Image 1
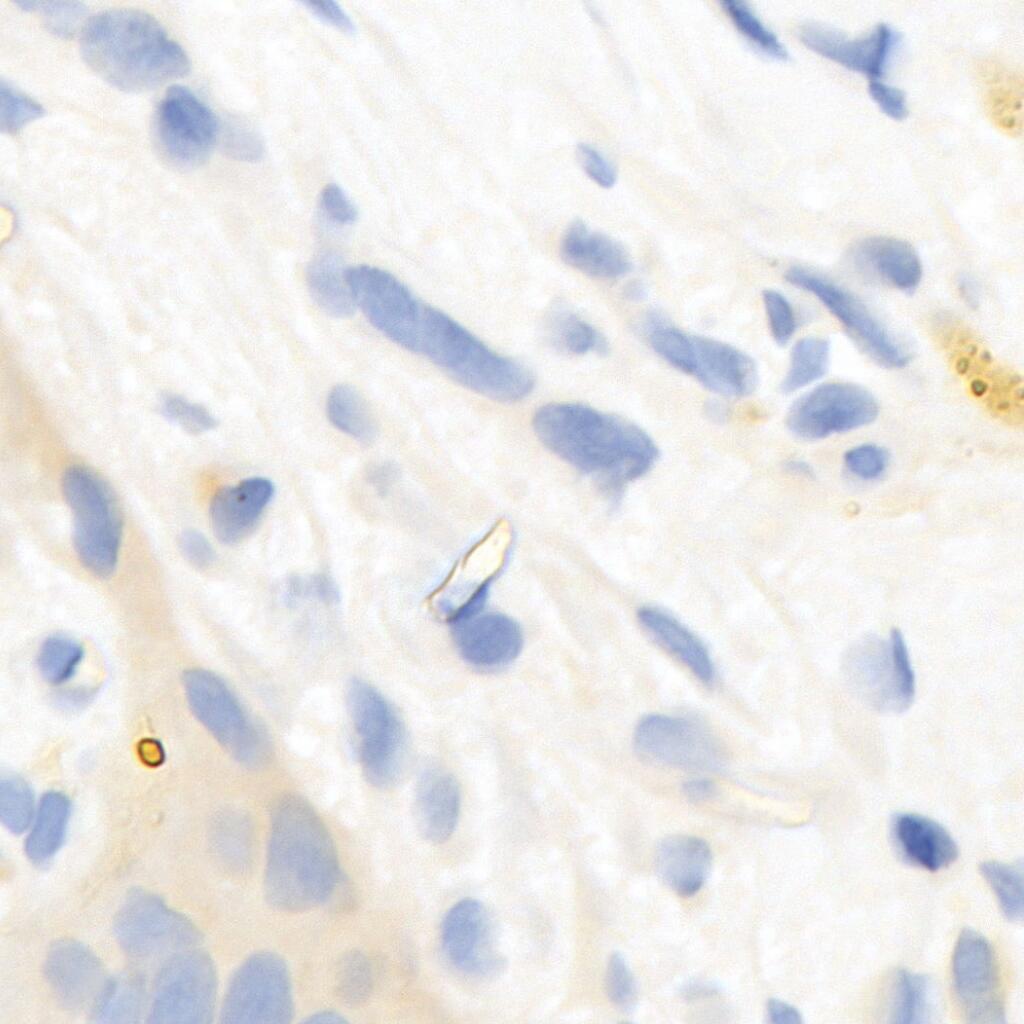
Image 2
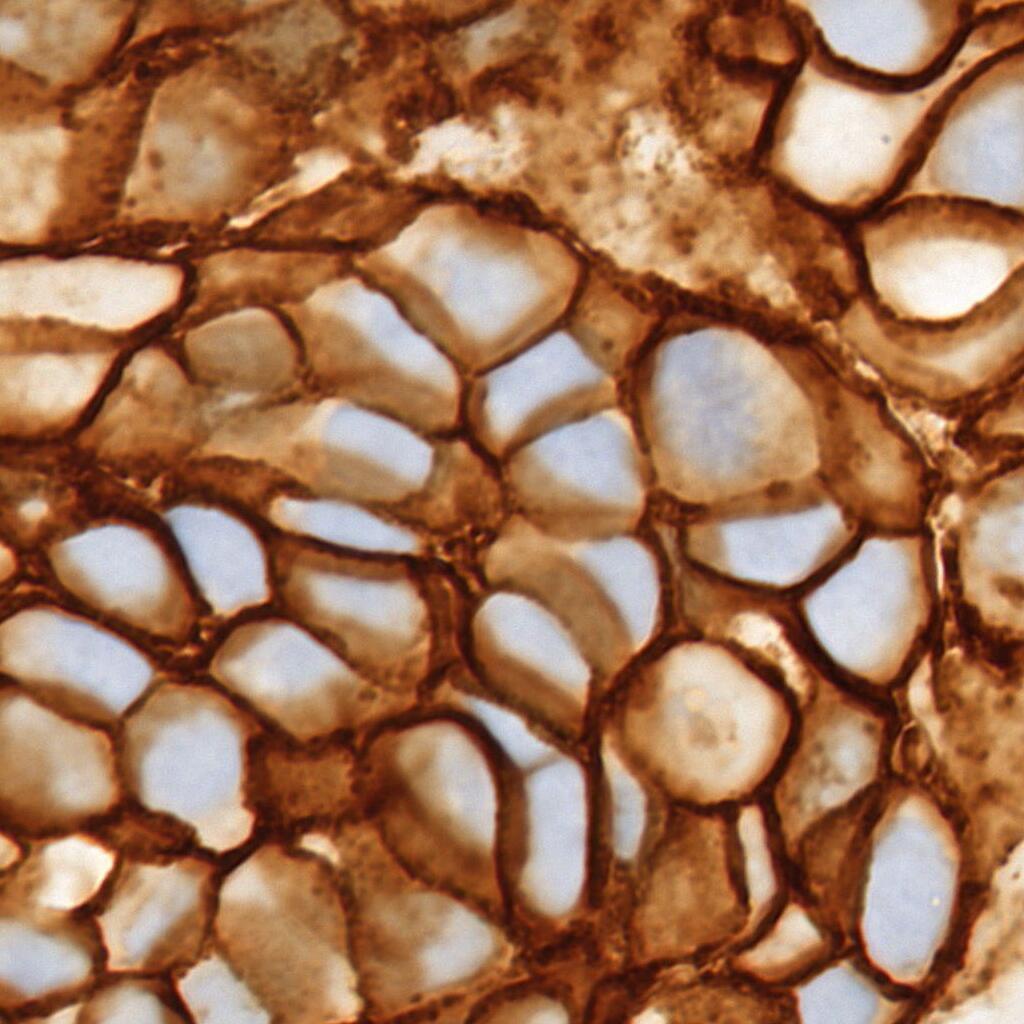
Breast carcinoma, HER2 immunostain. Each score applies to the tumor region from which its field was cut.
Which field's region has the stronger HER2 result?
The region of Image 2 (3+) scores higher than the region of Image 1 (0).
Image 1: negative.
Image 2: positive.